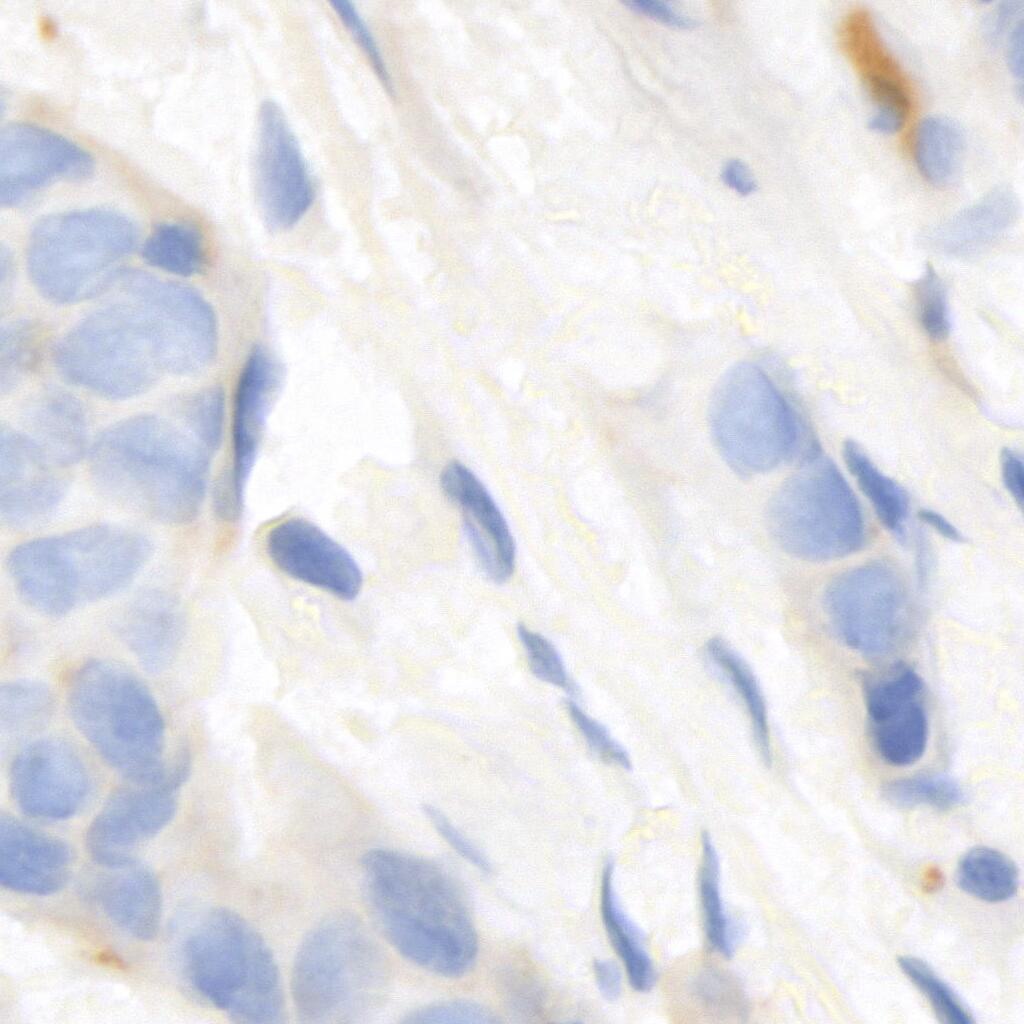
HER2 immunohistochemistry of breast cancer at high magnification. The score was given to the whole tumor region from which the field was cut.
IHC score of the tumor region: 1+
Interpretation: negative